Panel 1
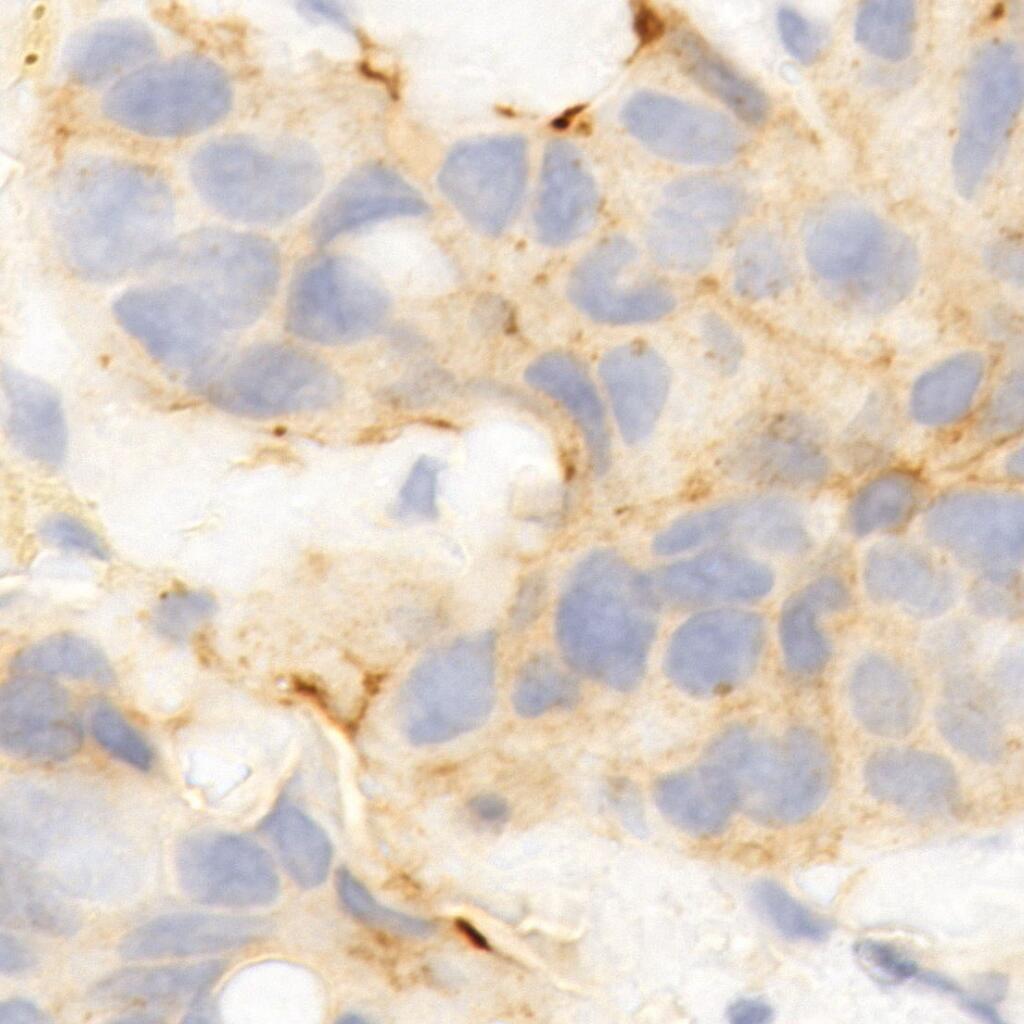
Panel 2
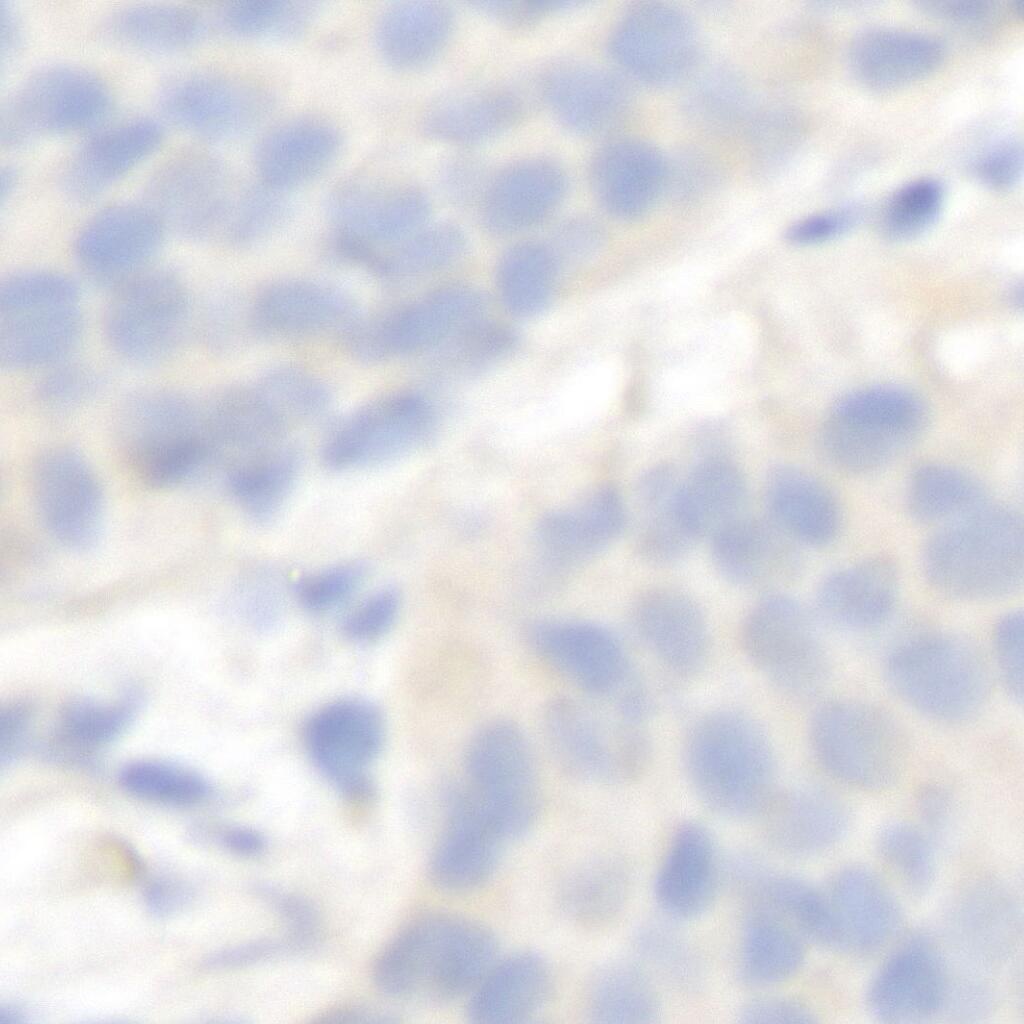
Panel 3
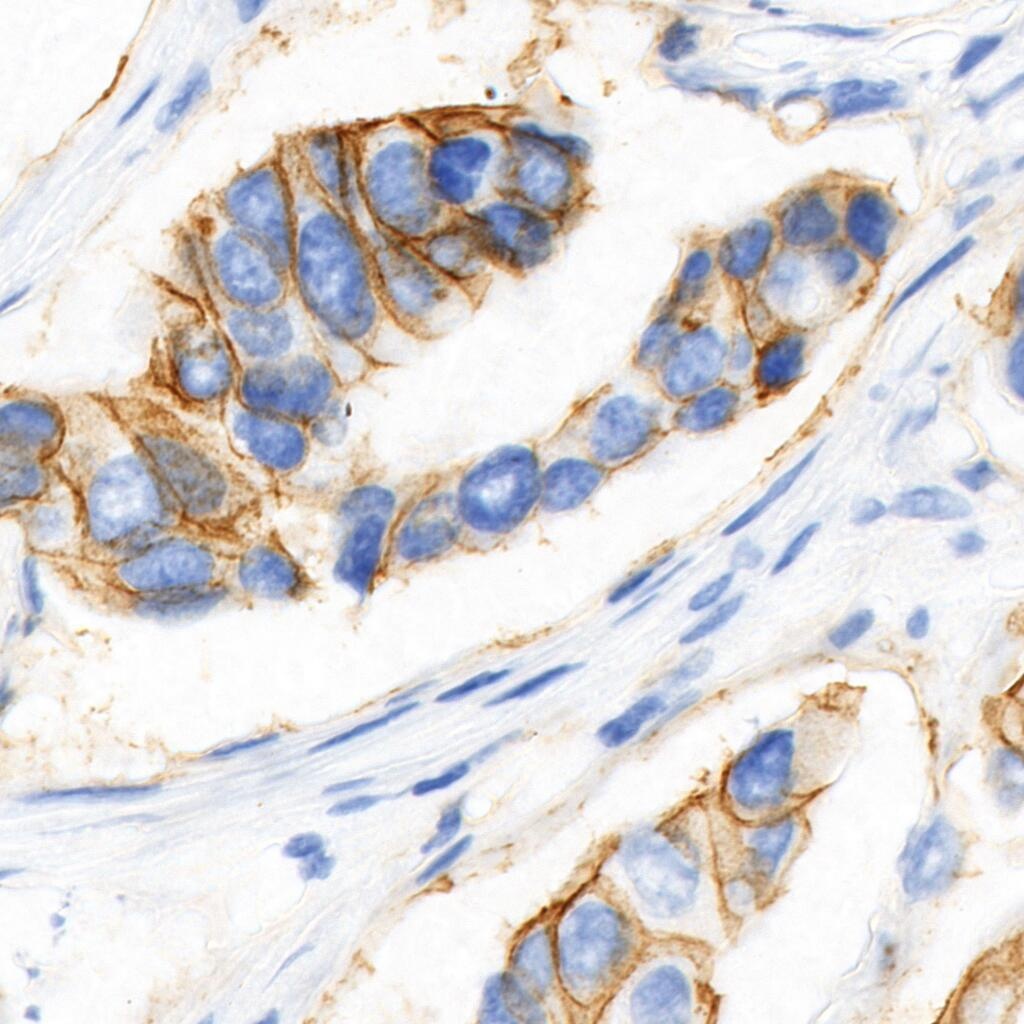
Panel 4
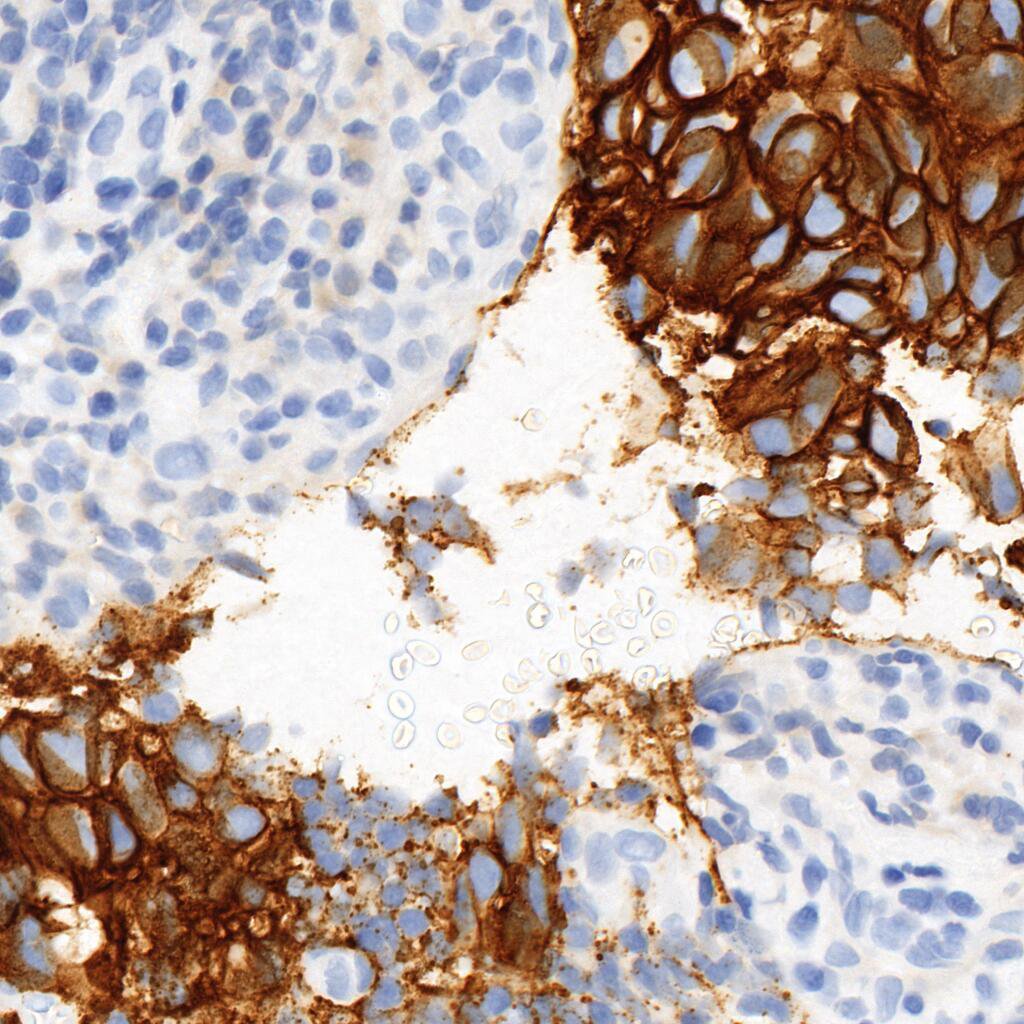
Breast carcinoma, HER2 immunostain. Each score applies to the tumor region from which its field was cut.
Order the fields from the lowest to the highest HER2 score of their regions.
Panel 2 (0), Panel 1 (1+), Panel 3 (2+), Panel 4 (3+).
Panel 1: negative.
Panel 2: negative.
Panel 3: equivocal.
Panel 4: positive.